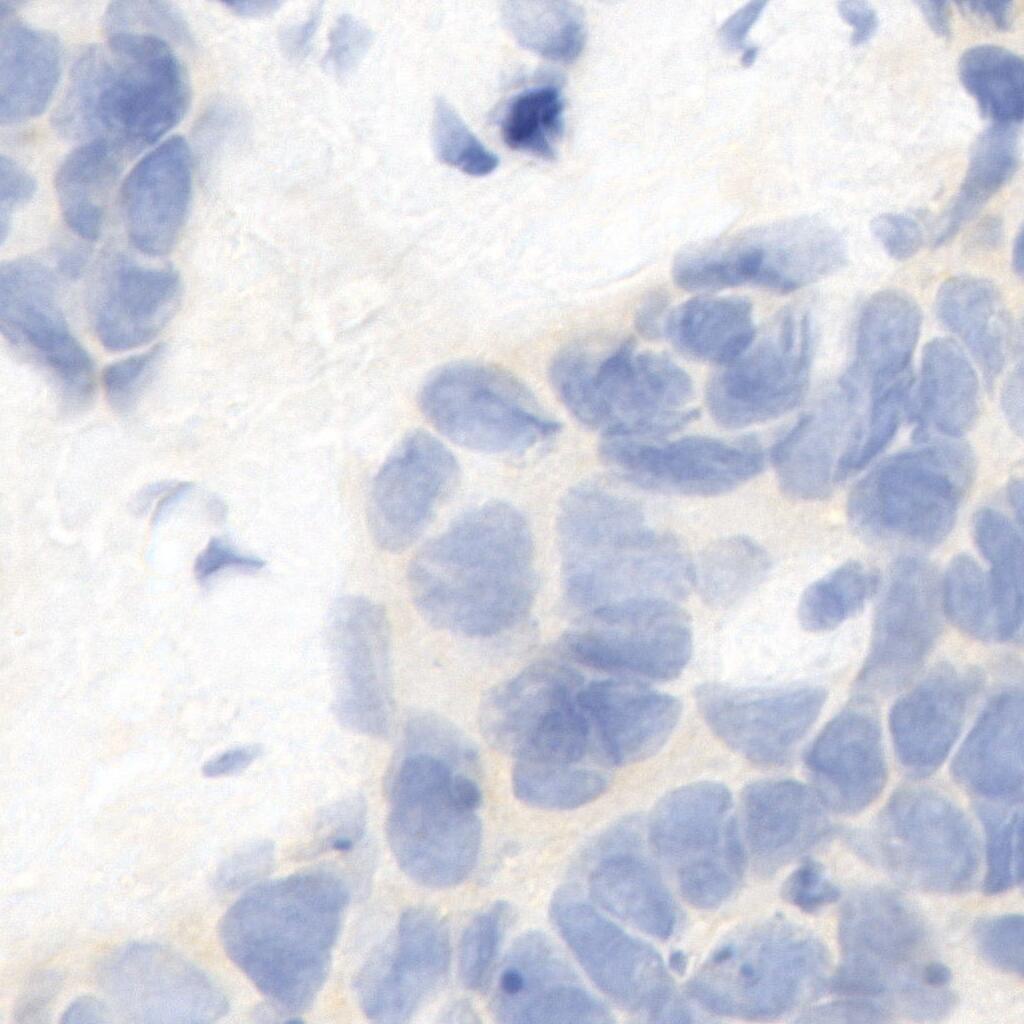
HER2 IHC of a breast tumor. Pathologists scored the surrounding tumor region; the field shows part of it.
Region's HER2 IHC score: 0
Interpretation: negative